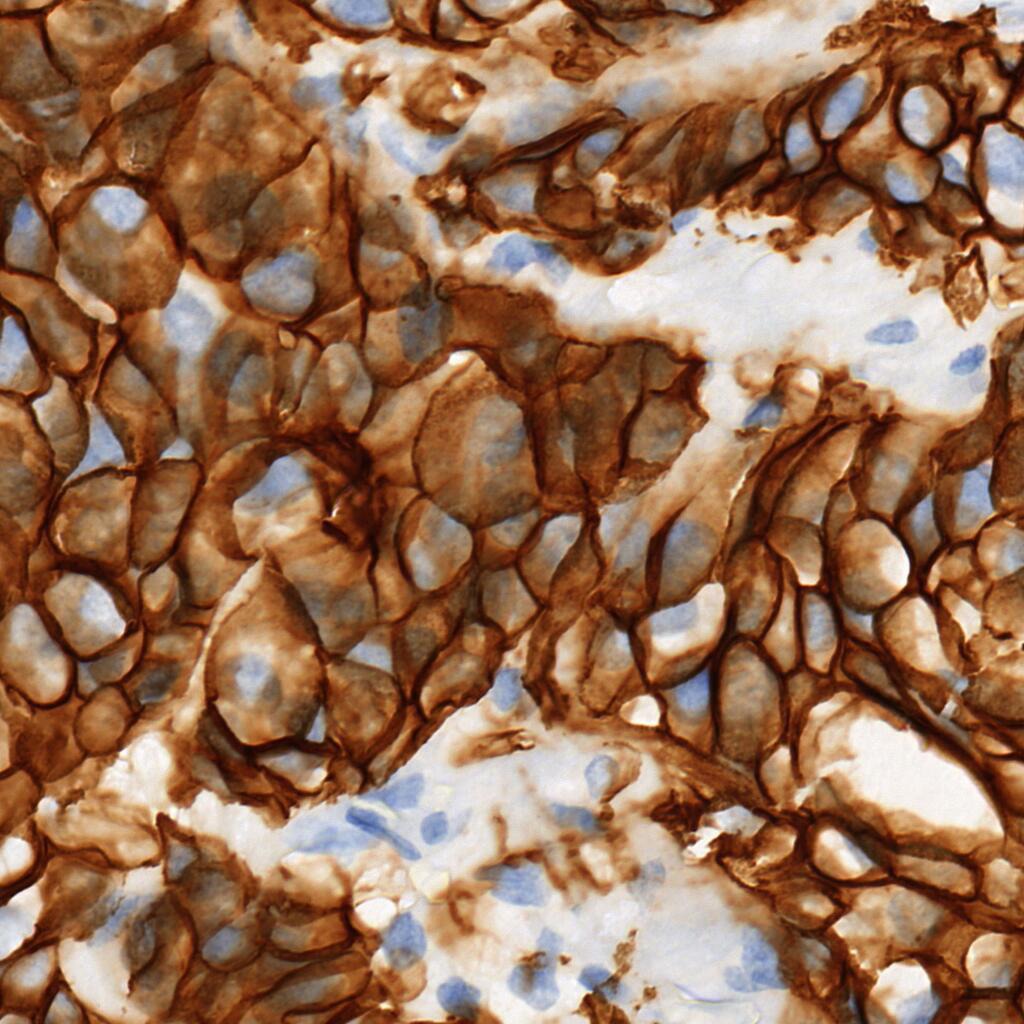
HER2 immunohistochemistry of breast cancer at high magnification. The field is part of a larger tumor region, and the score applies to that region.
{"region_her2_score": "3+", "interpretation": "positive"}